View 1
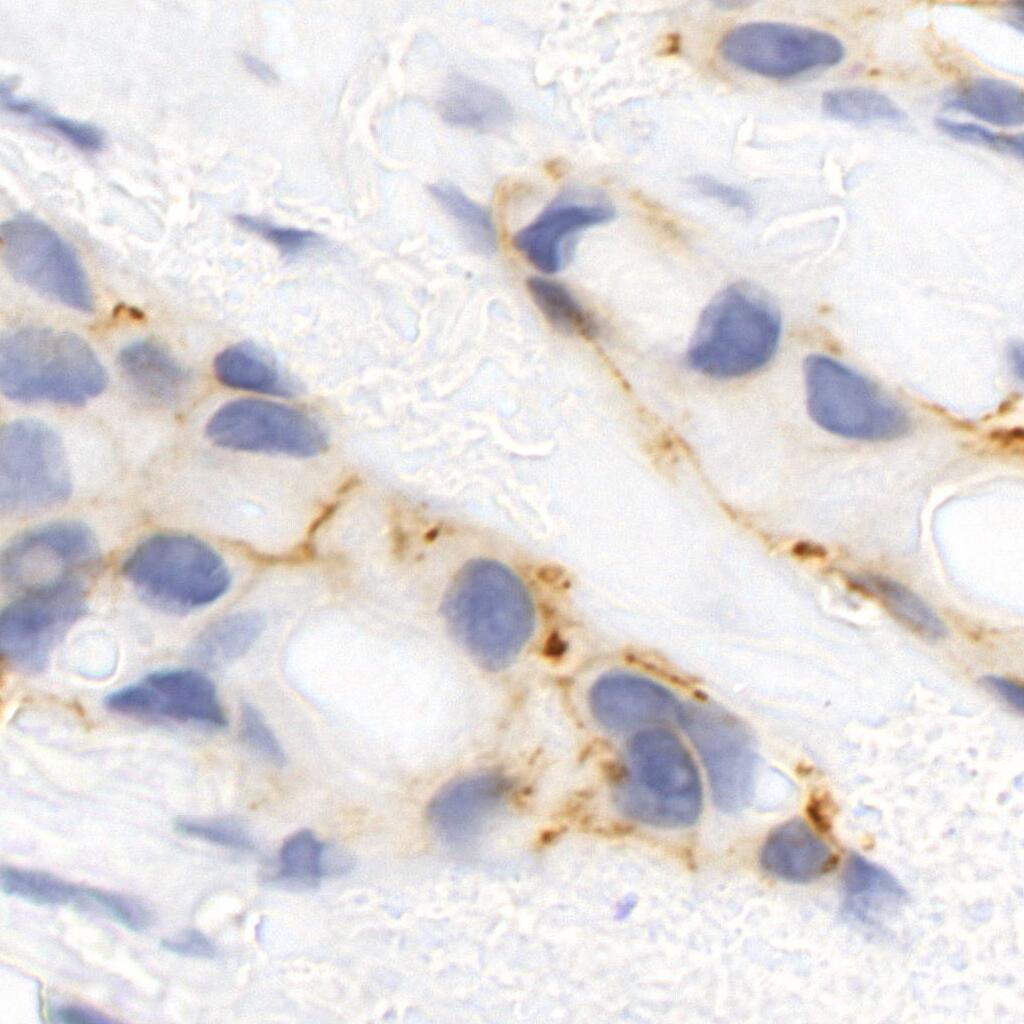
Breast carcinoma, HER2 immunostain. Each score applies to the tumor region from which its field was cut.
The region is negative for HER2 by immunohistochemistry (score 1+).
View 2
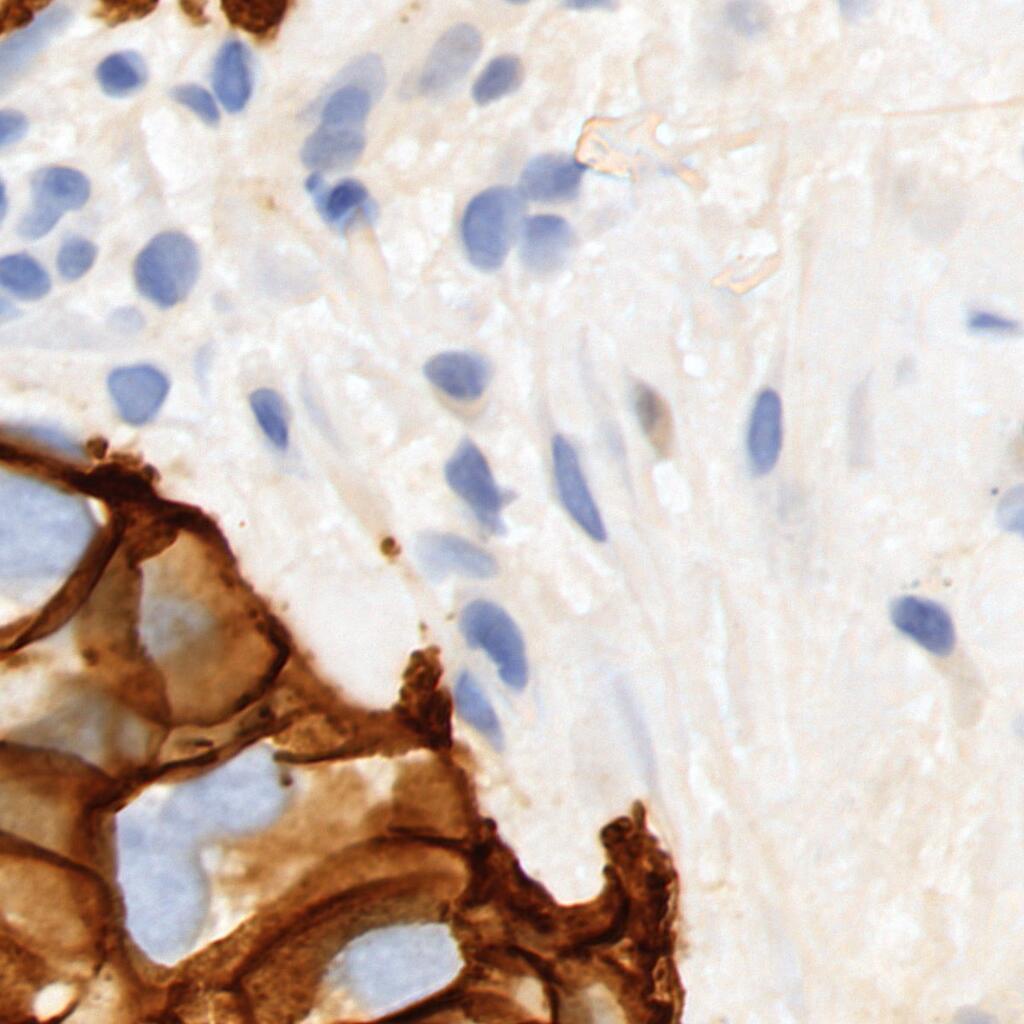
IHC score of the tumor region: 3+, positive. This score means intense, complete circumferential membrane staining in over 10% of tumor cells.